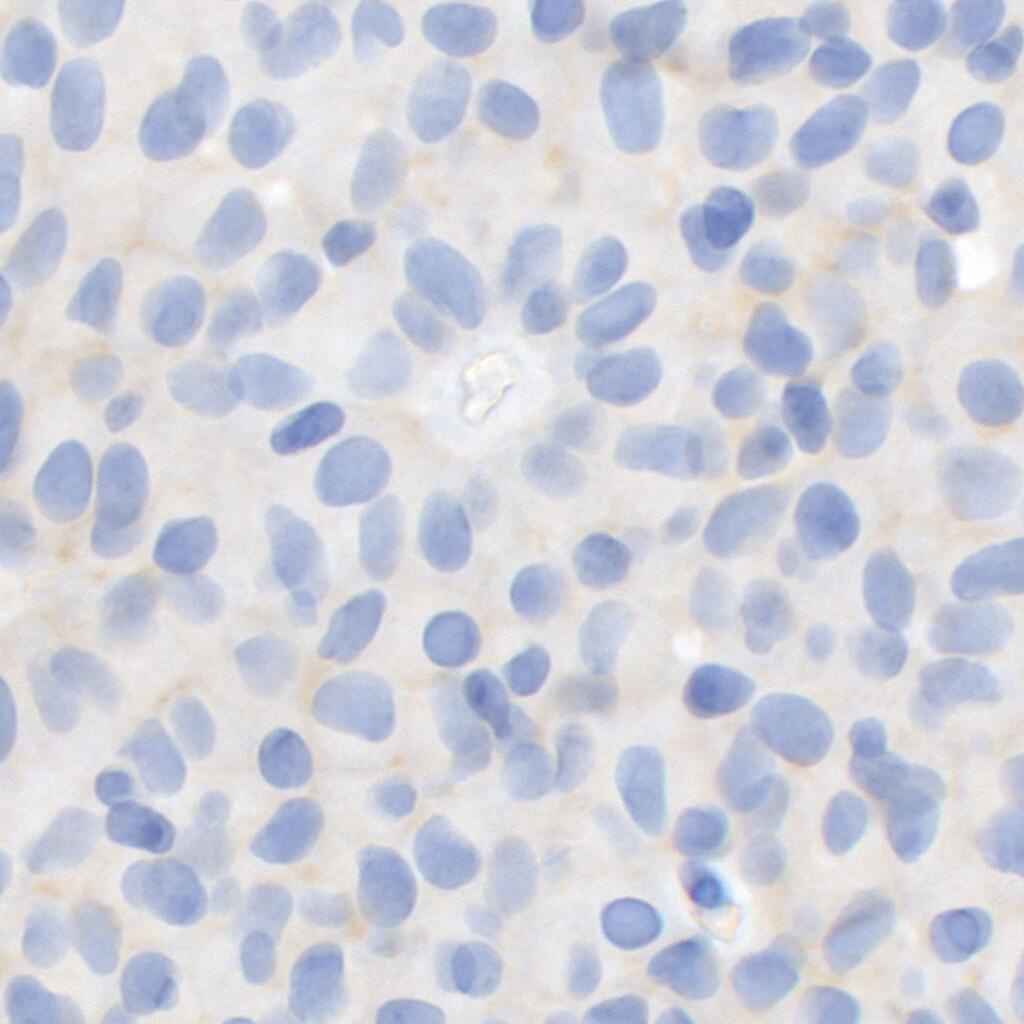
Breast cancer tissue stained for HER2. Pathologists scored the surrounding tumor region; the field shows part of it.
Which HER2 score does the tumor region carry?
Region's HER2 IHC score: 0, negative.